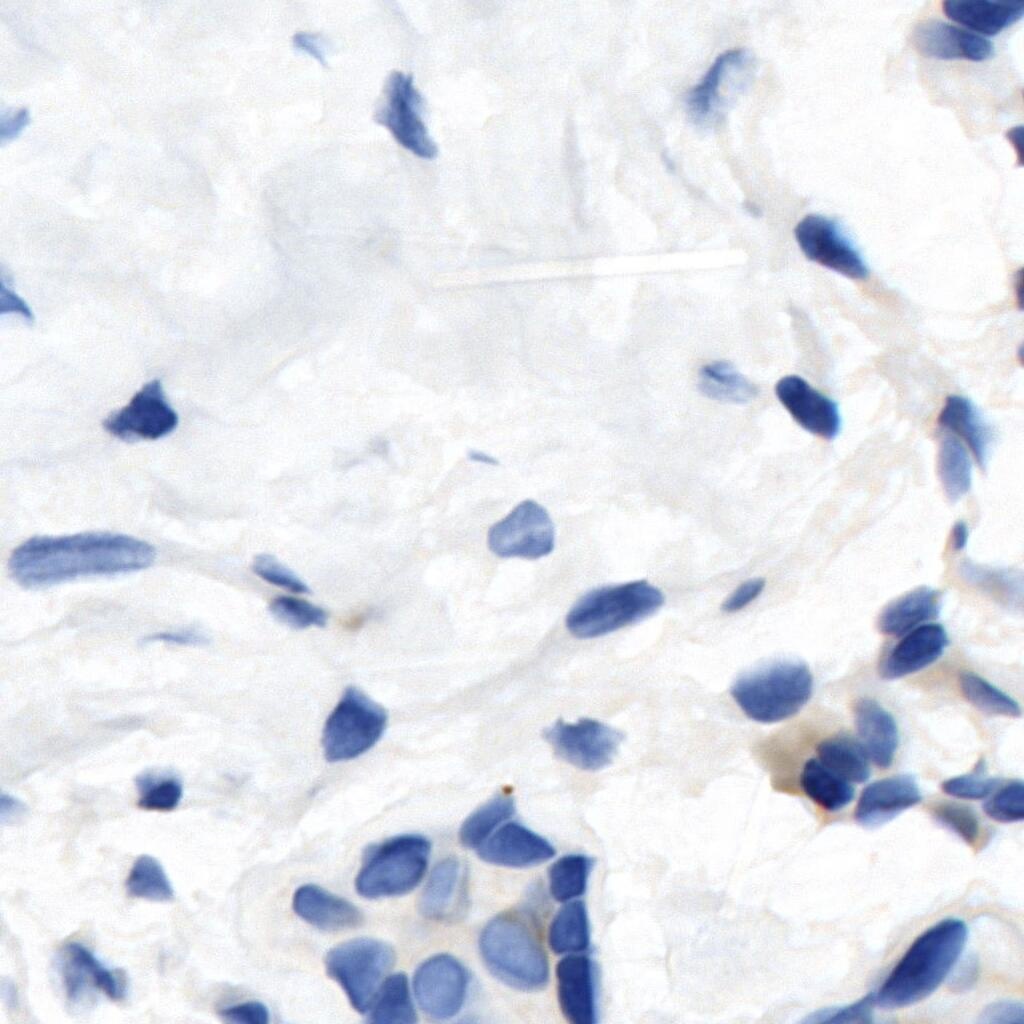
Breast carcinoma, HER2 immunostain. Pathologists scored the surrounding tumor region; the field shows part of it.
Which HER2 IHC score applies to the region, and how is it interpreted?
The region is negative for HER2 by immunohistochemistry (score 0).